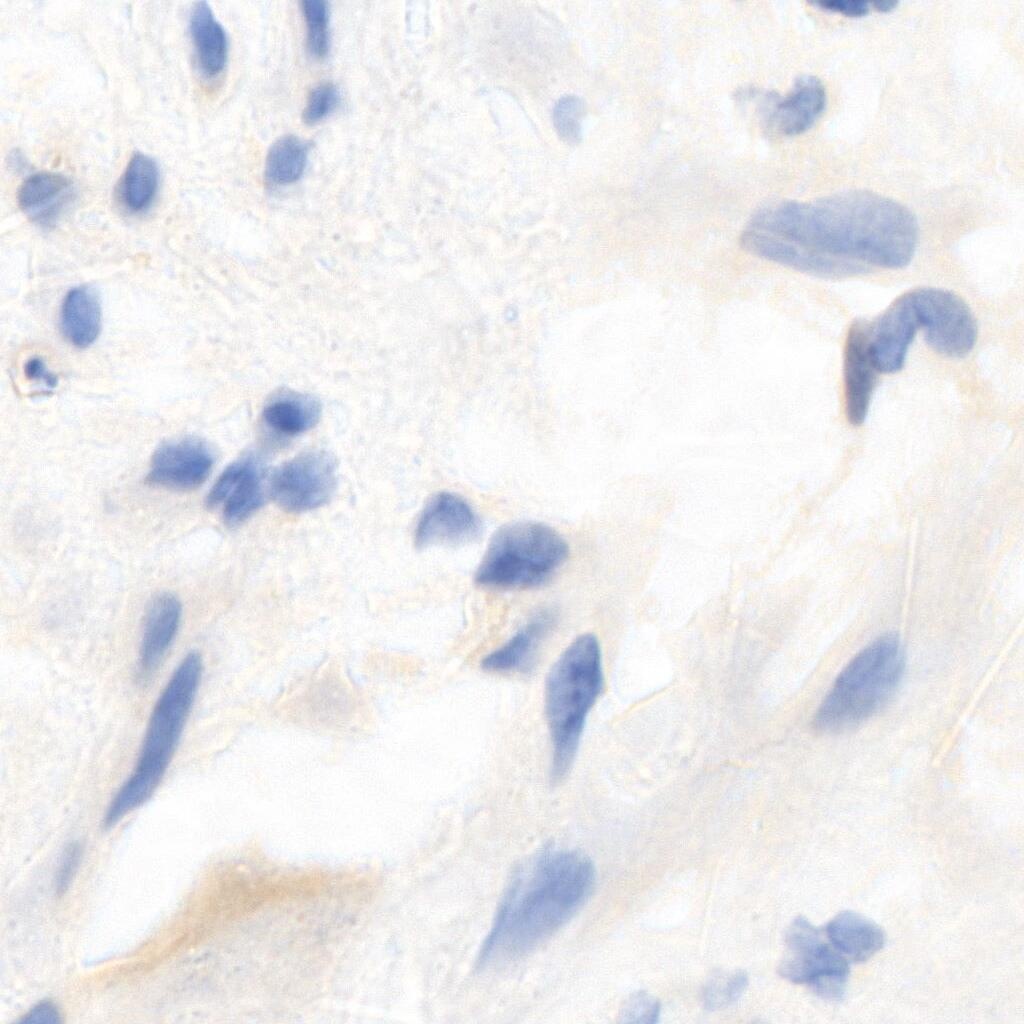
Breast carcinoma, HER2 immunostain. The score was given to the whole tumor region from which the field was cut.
The region scores 0, which is negative.